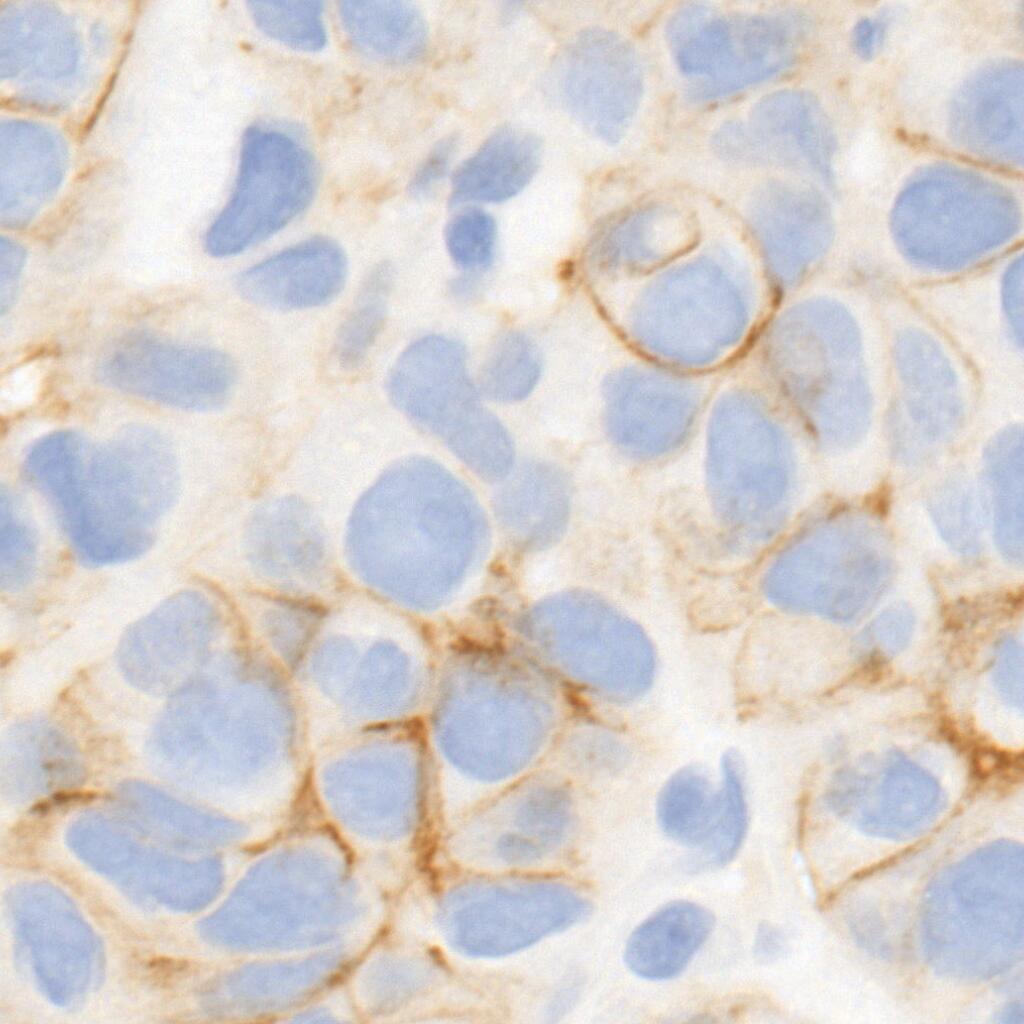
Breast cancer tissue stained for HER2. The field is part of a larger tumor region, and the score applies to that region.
IHC score of the tumor region: 1+, negative.